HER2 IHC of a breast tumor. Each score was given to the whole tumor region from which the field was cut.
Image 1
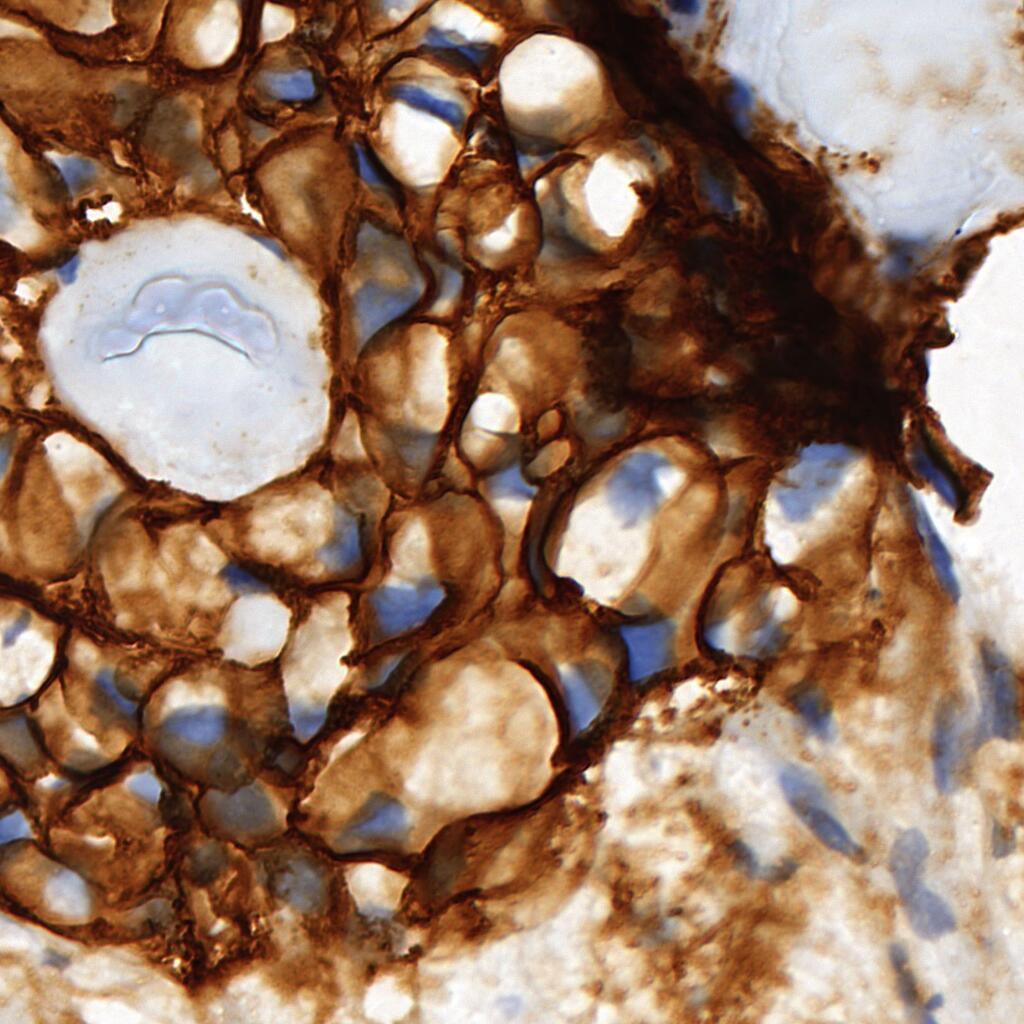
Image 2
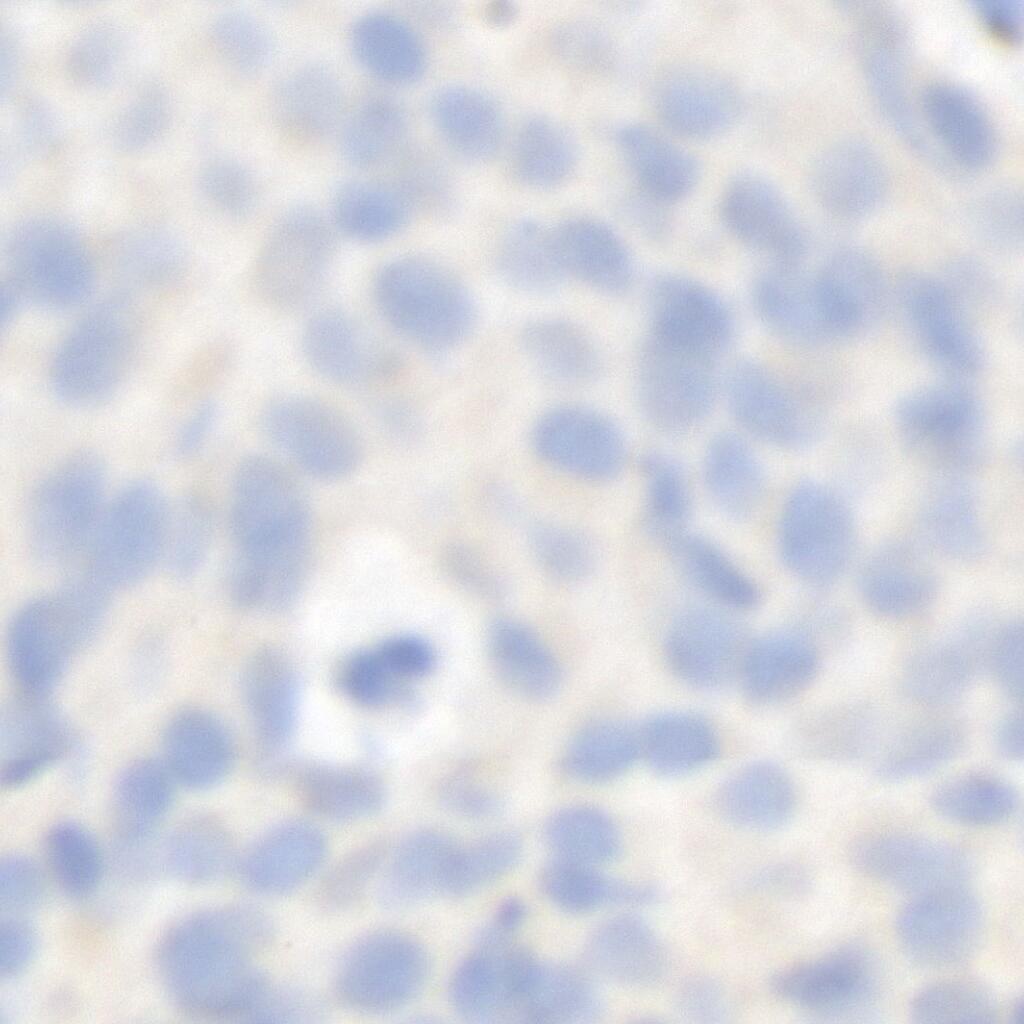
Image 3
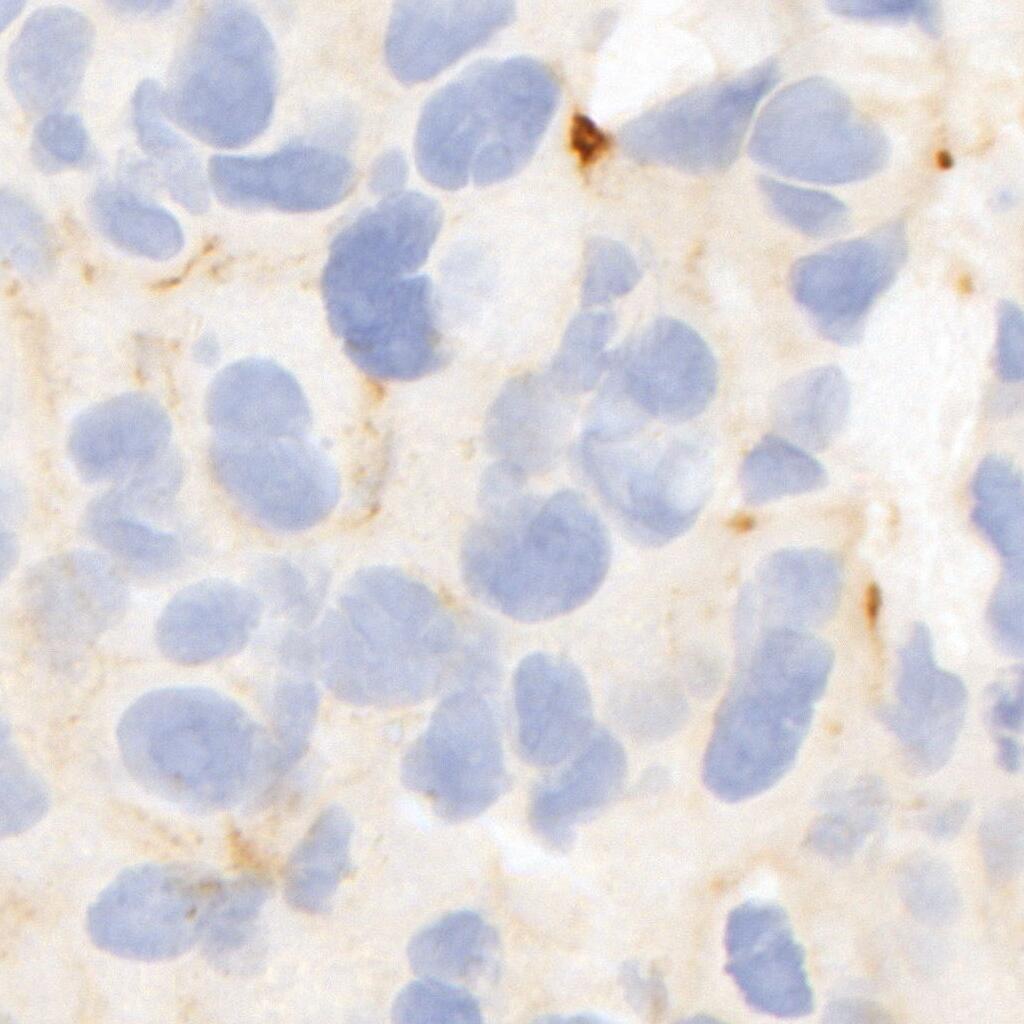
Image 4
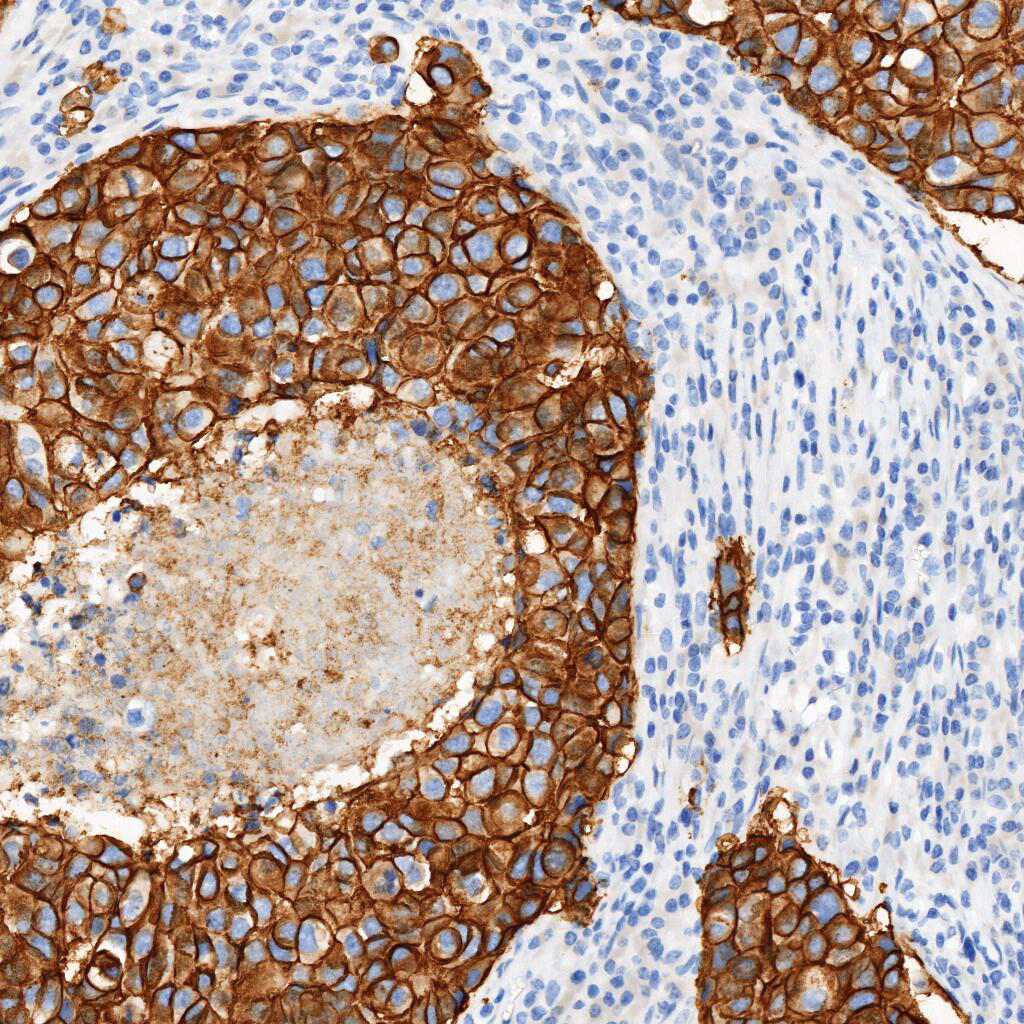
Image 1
{"region_her2_score": "3+", "interpretation": "positive"}
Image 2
{"region_her2_ihc_score": "0", "interpretation": "negative"}
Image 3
{"region_her2_ihc_score": "1+", "interpretation": "negative"}
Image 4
{"region_her2_score": "3+", "interpretation": "positive"}